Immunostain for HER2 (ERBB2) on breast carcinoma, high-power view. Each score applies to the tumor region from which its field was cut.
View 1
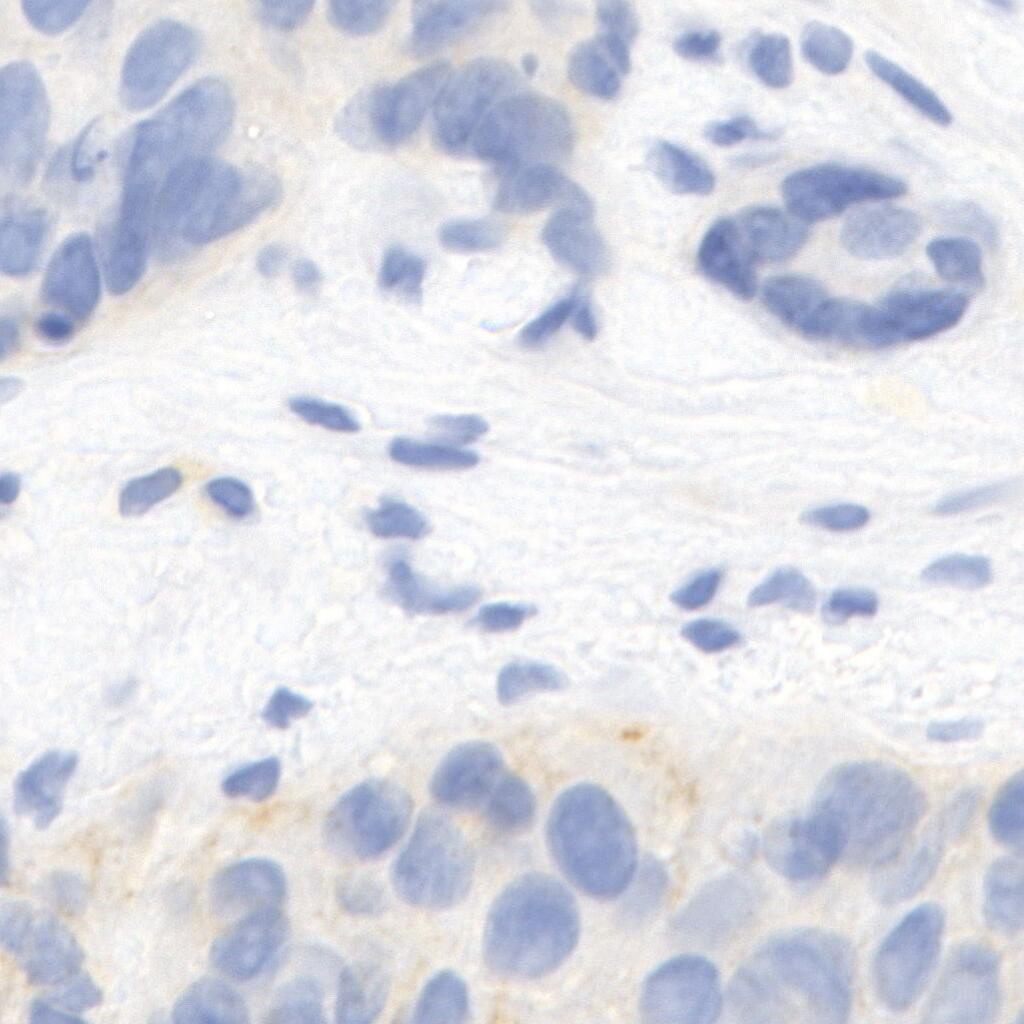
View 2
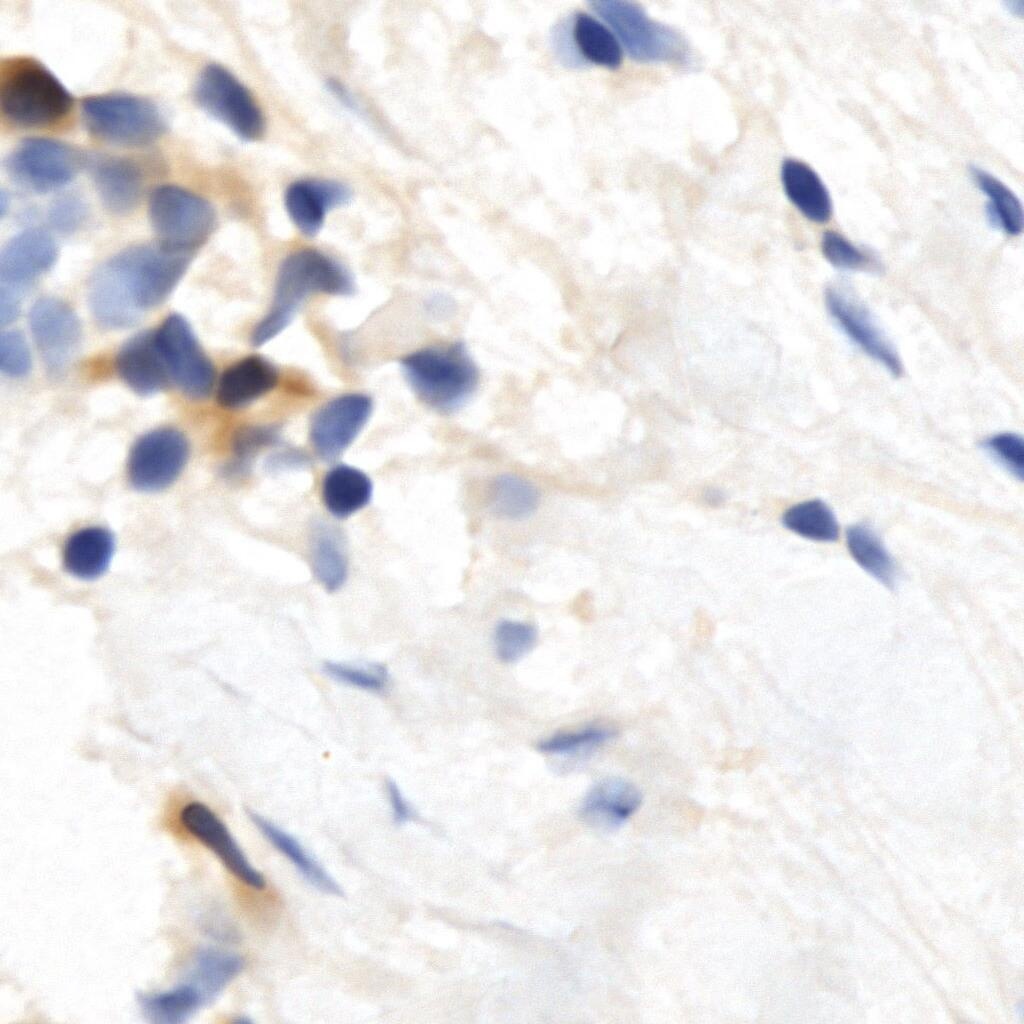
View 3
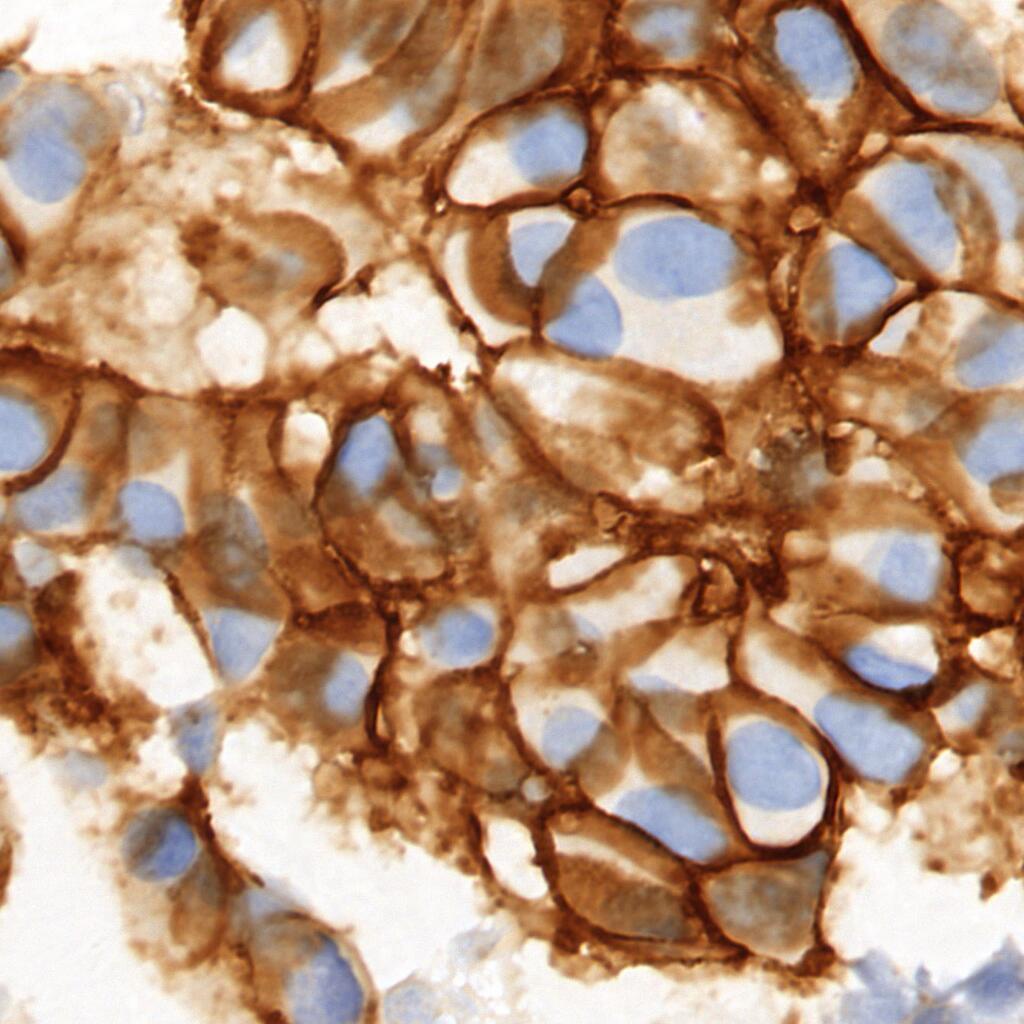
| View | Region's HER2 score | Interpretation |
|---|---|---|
| 1 | 0 | negative |
| 2 | 0 | negative |
| 3 | 3+ | positive |